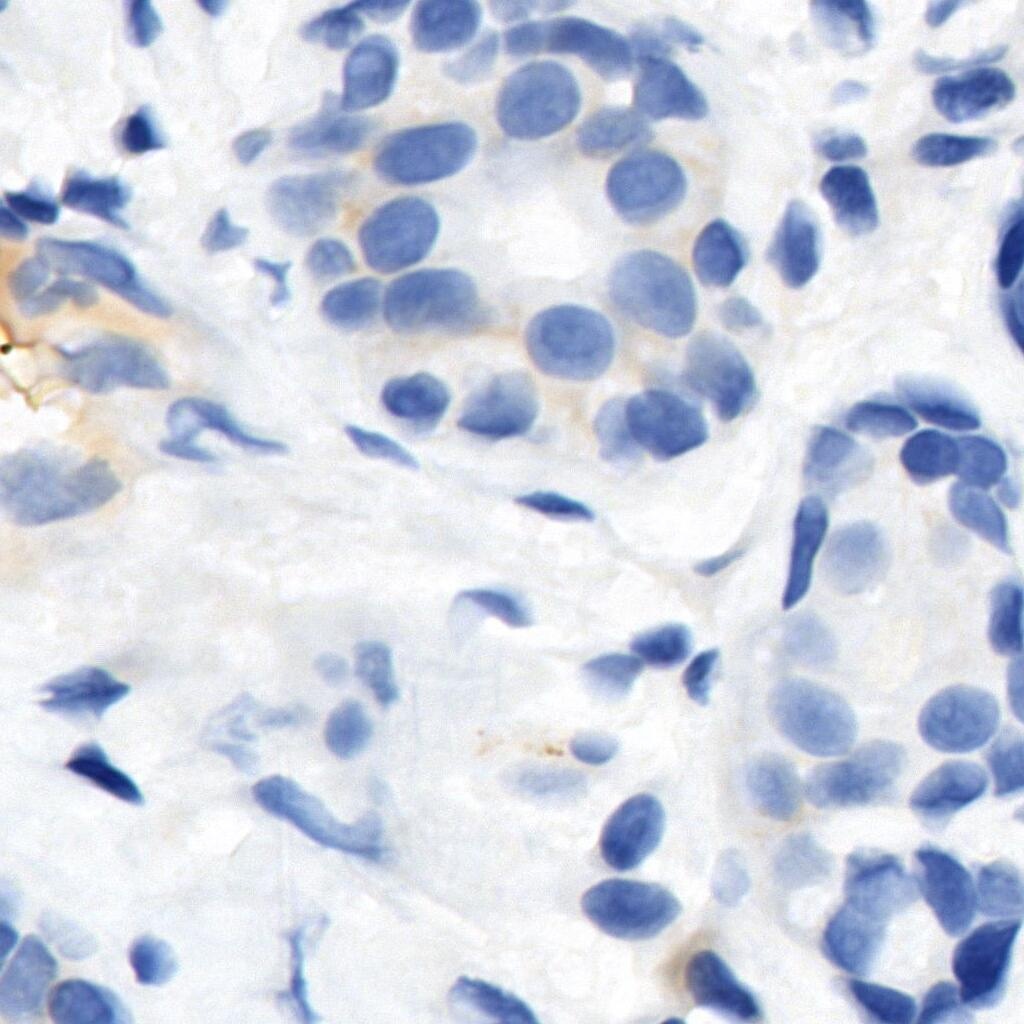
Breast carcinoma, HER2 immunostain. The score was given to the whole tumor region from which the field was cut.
HER2 score of the region: 0
Interpretation: negative